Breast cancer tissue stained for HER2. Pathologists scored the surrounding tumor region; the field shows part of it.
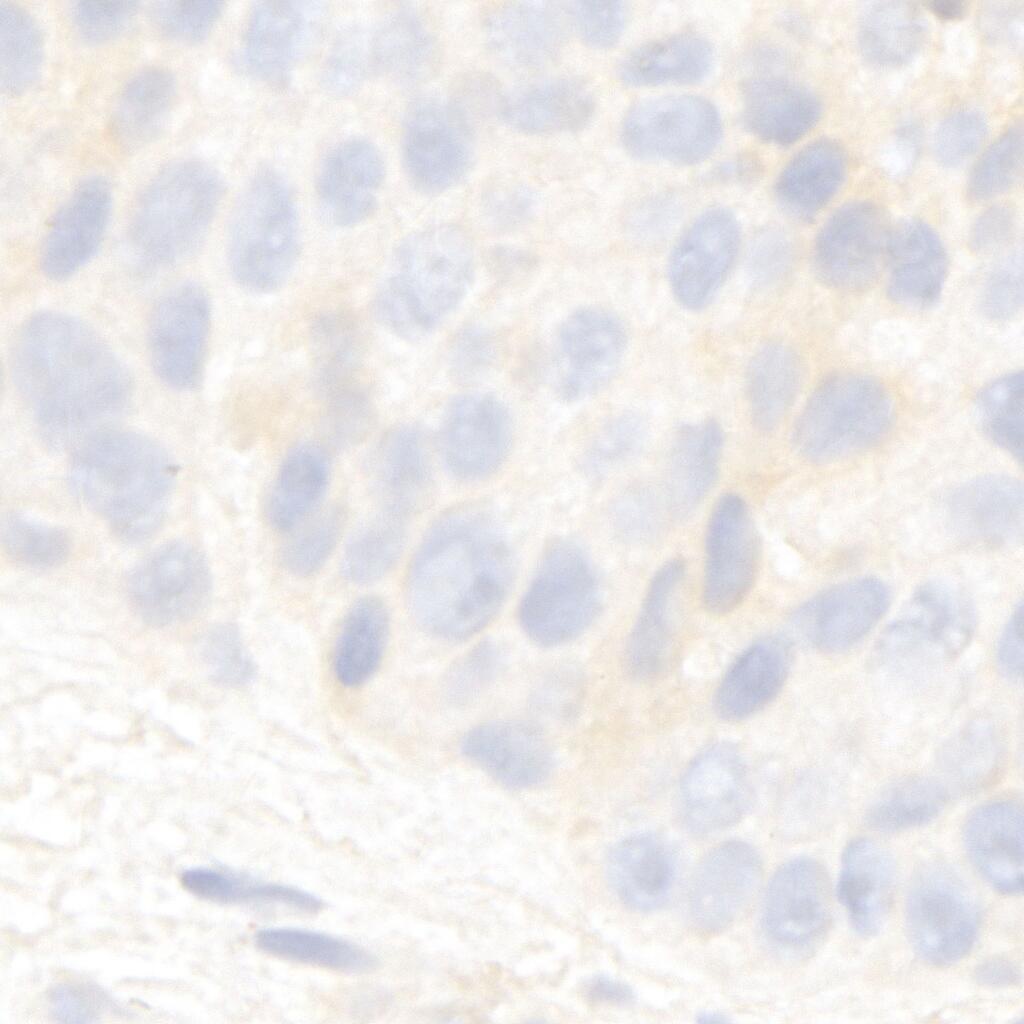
The region scores 0, which is negative.